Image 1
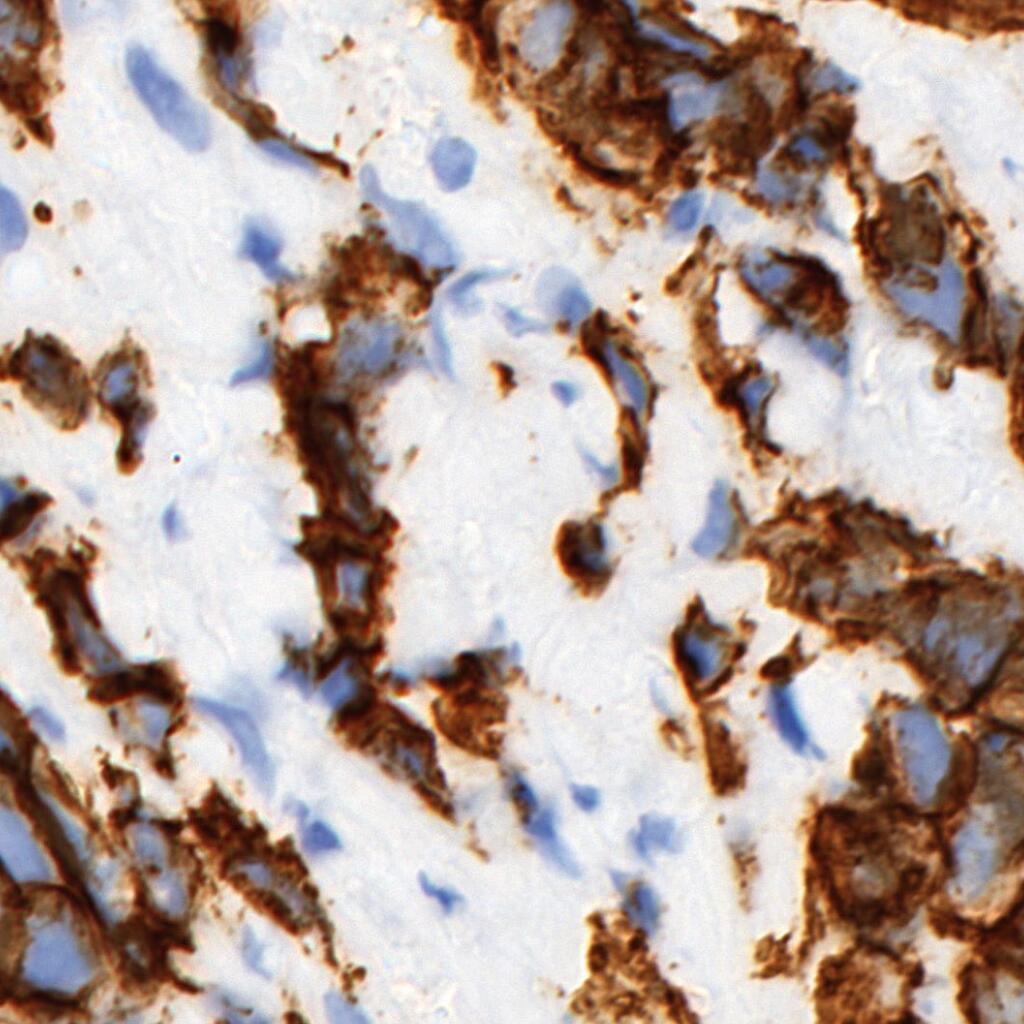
HER2 IHC of a breast tumor.
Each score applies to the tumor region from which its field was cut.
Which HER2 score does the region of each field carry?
Region's HER2 IHC score: 3+, positive.
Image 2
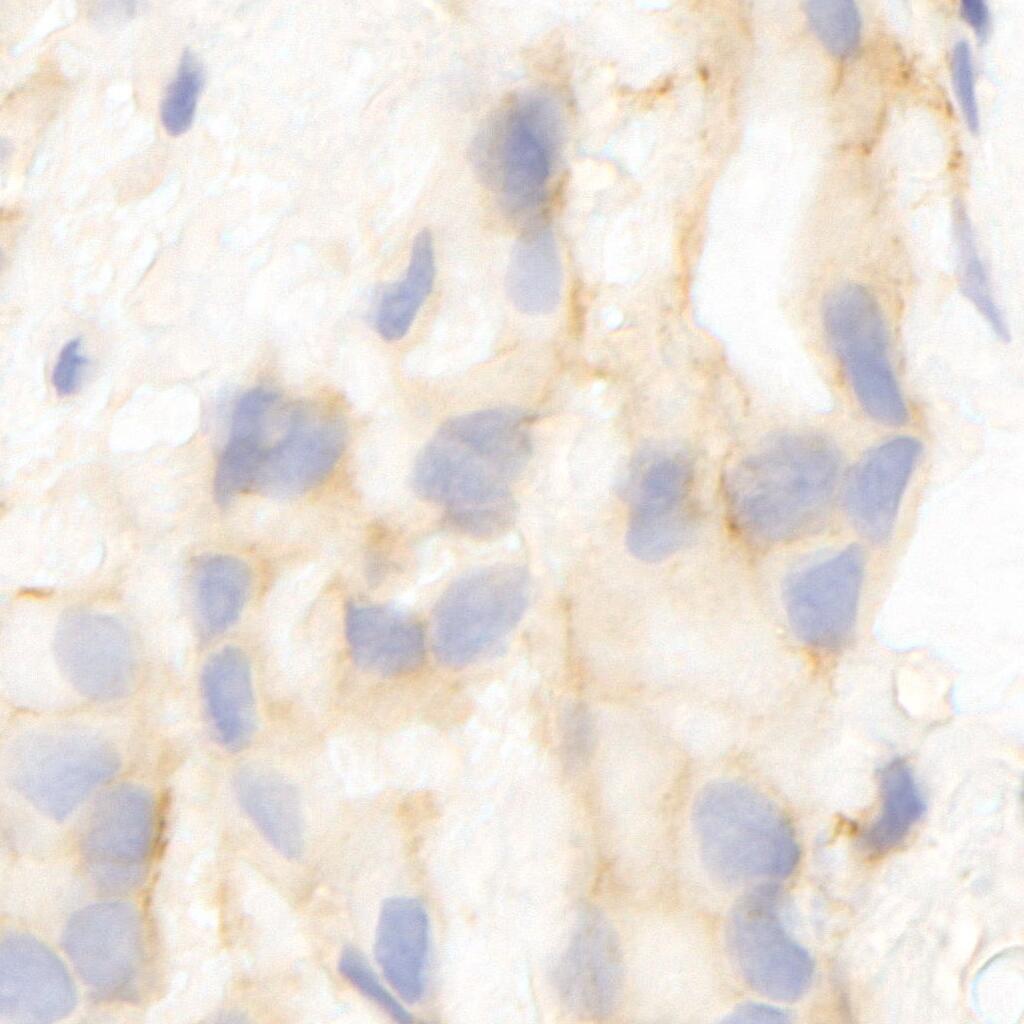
The region scores 1+, a score defined as faint or weak, incomplete membrane staining. The result is negative.